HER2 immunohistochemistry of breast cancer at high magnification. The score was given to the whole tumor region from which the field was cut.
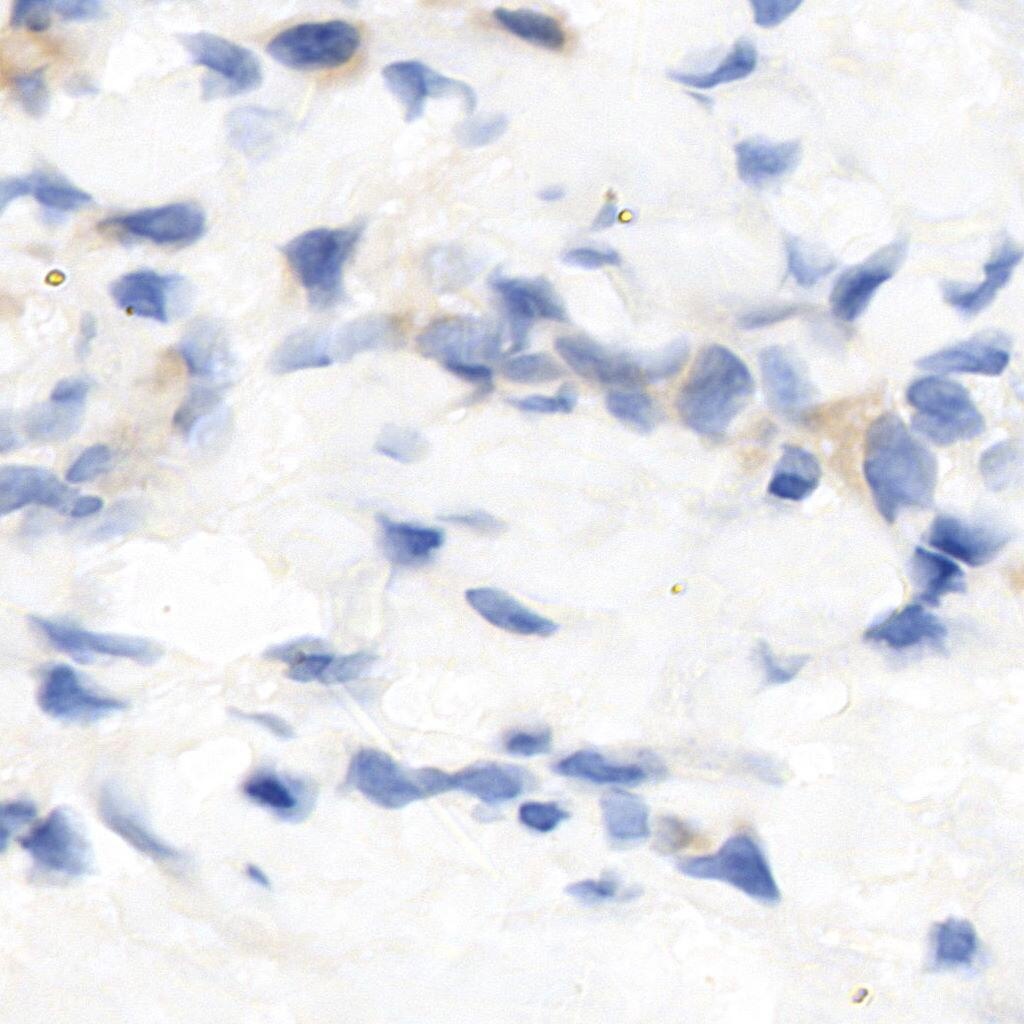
The region scores 0, which is negative.